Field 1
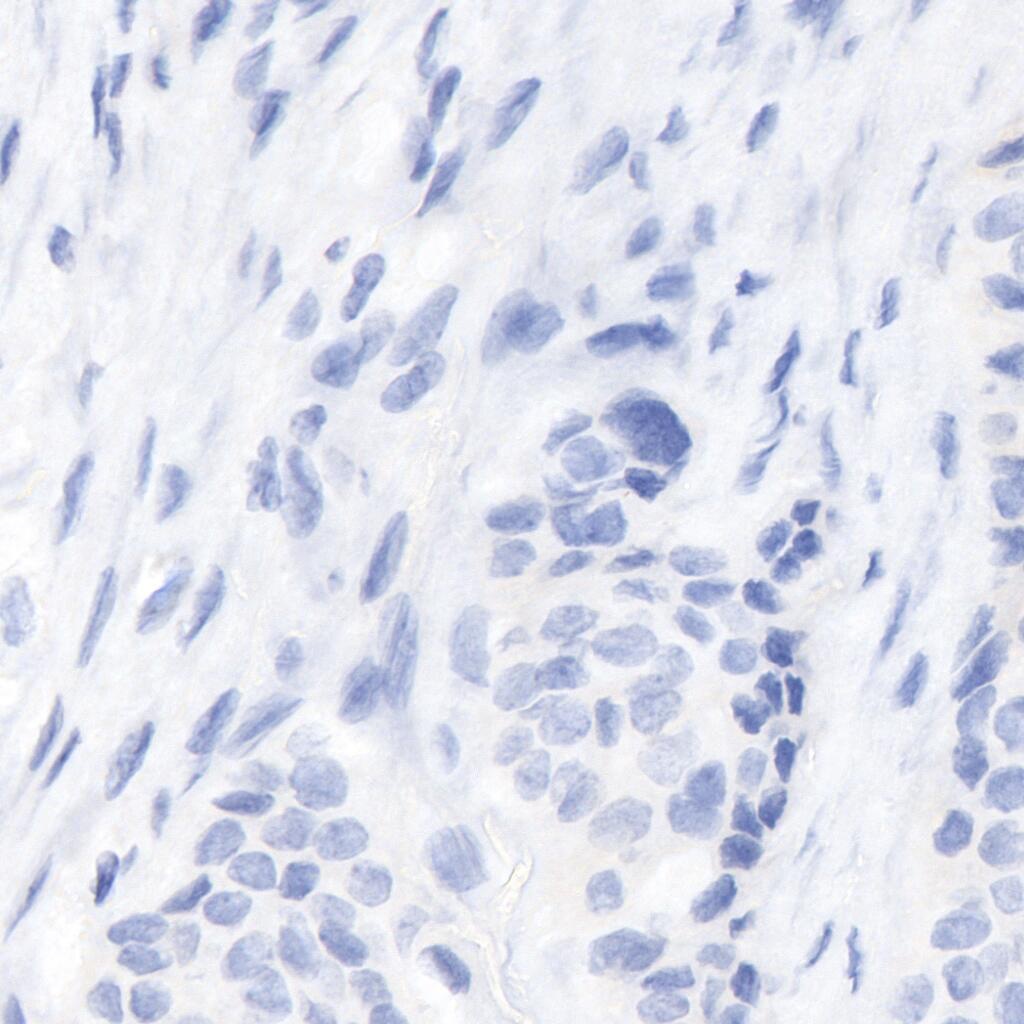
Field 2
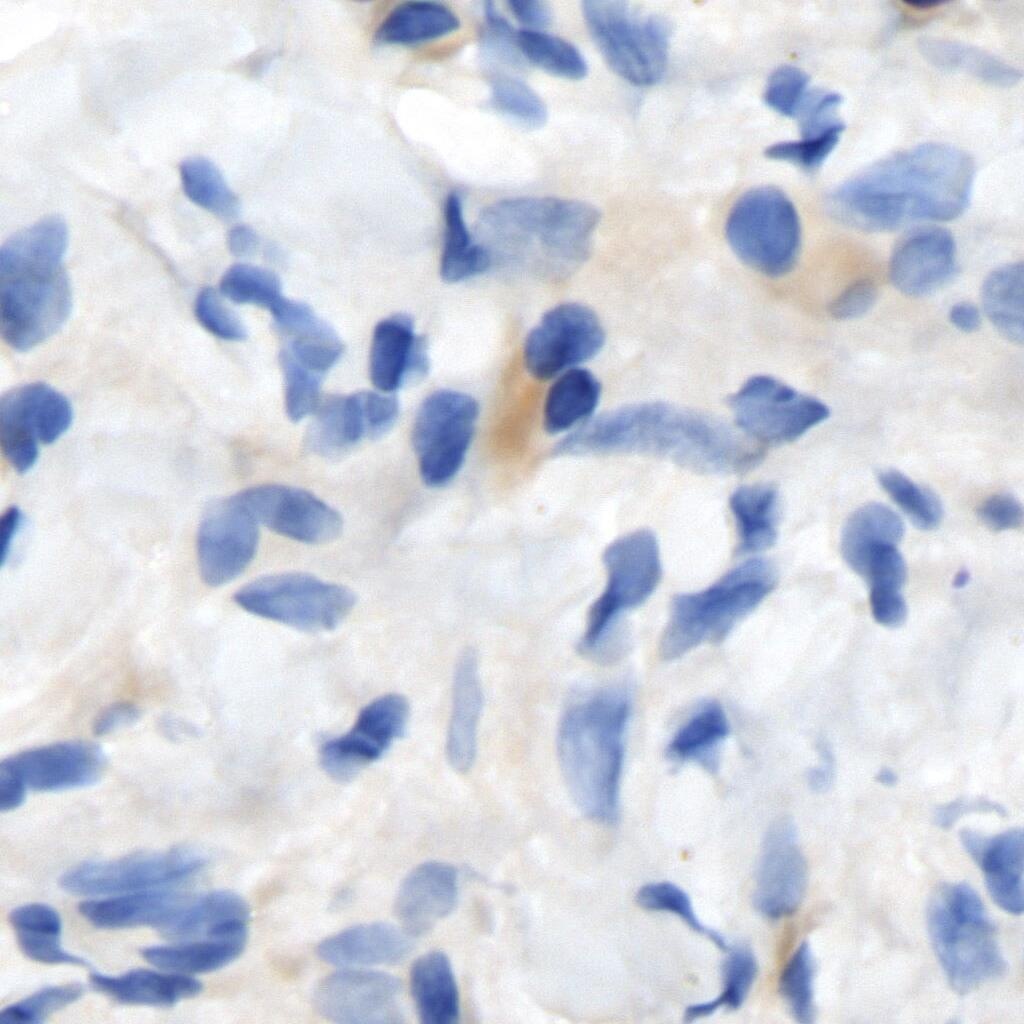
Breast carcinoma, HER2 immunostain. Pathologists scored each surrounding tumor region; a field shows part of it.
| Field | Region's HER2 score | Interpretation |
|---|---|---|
| 1 | 0 | negative |
| 2 | 0 | negative |